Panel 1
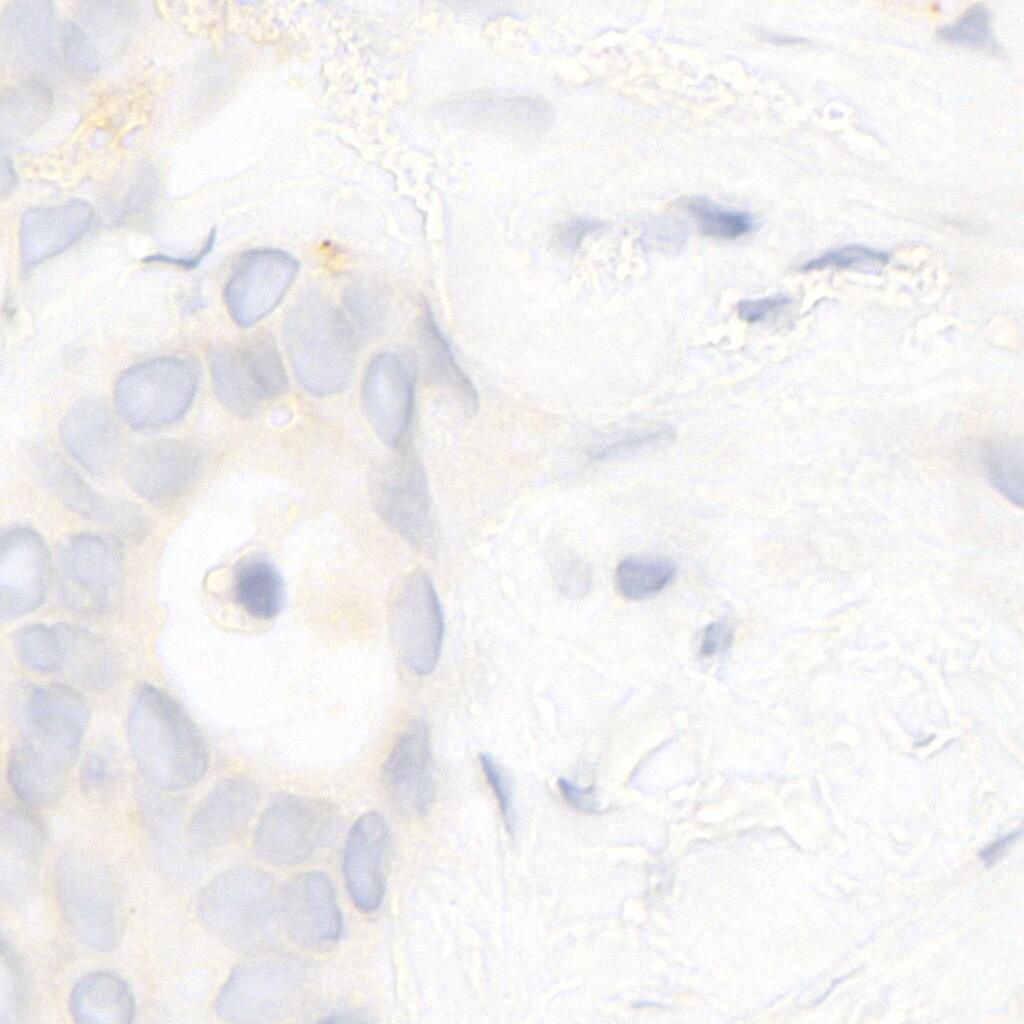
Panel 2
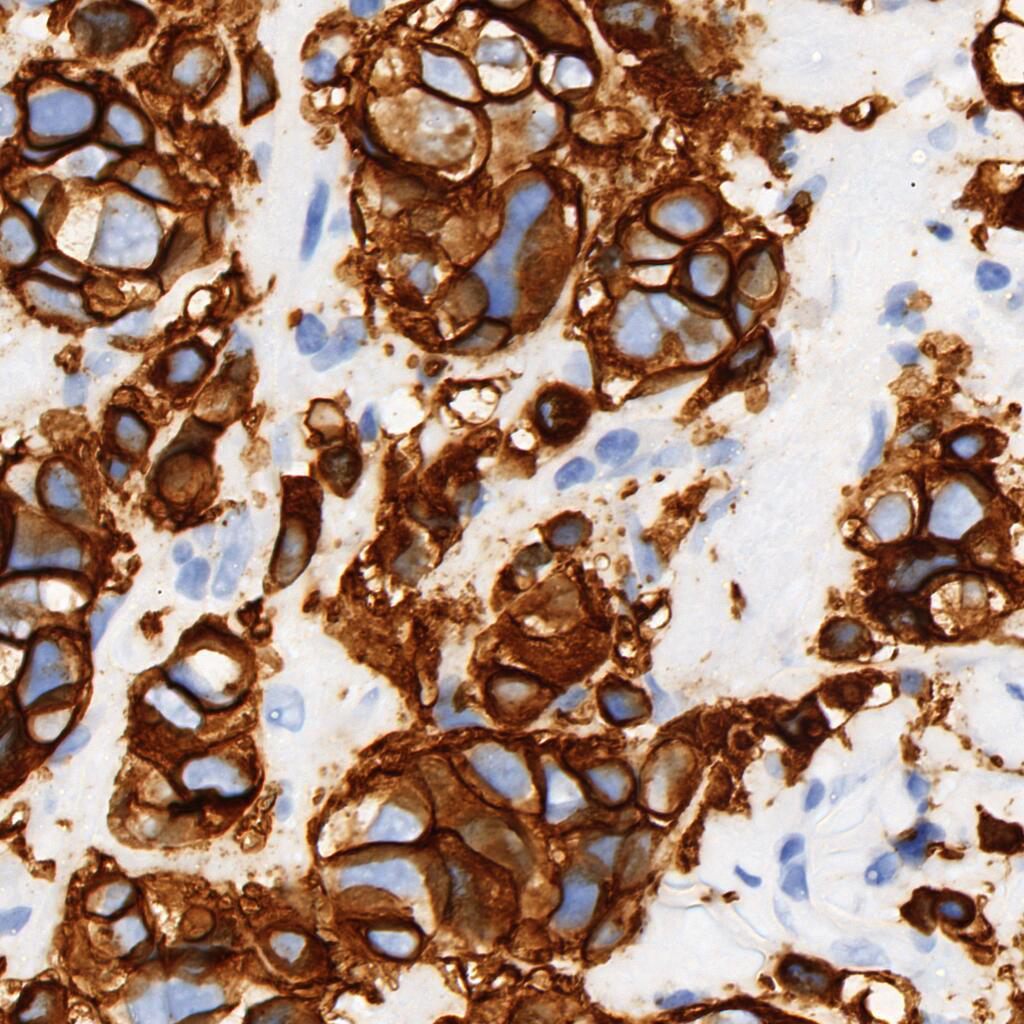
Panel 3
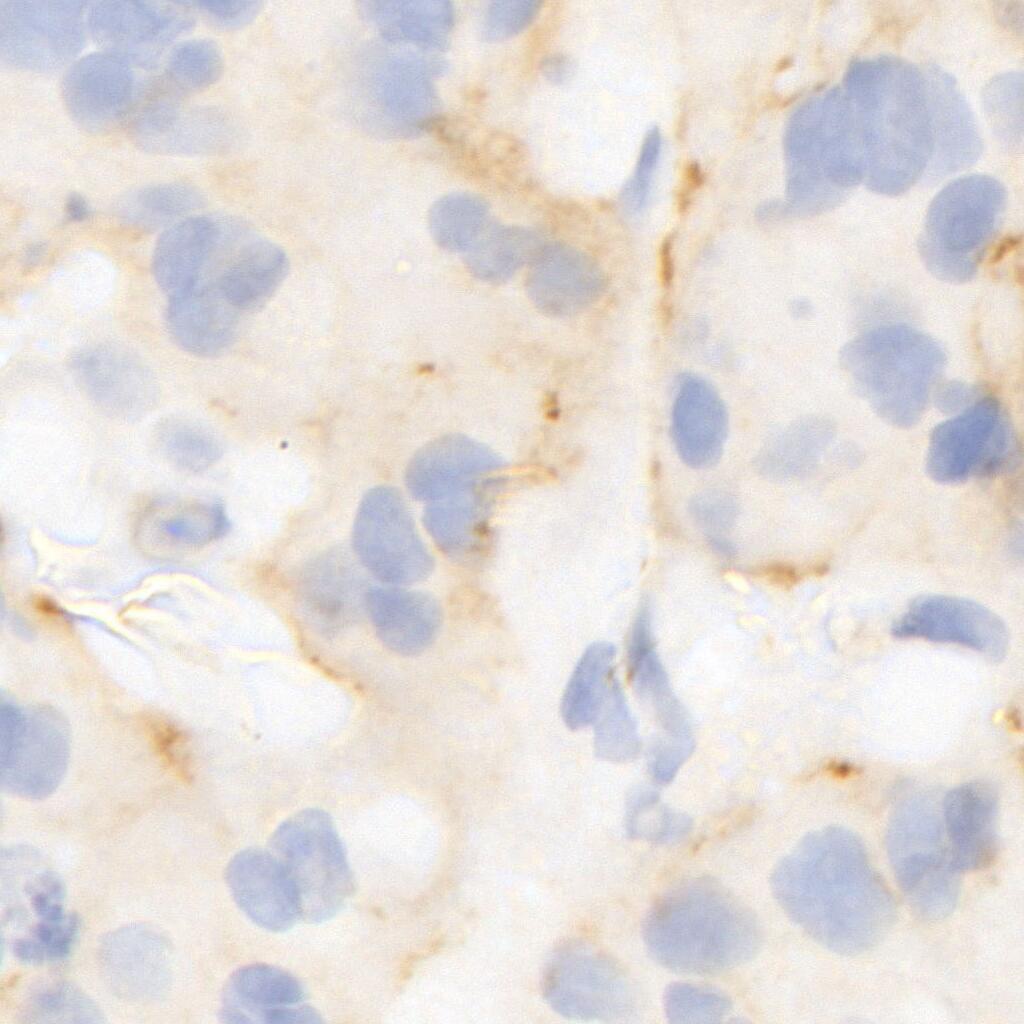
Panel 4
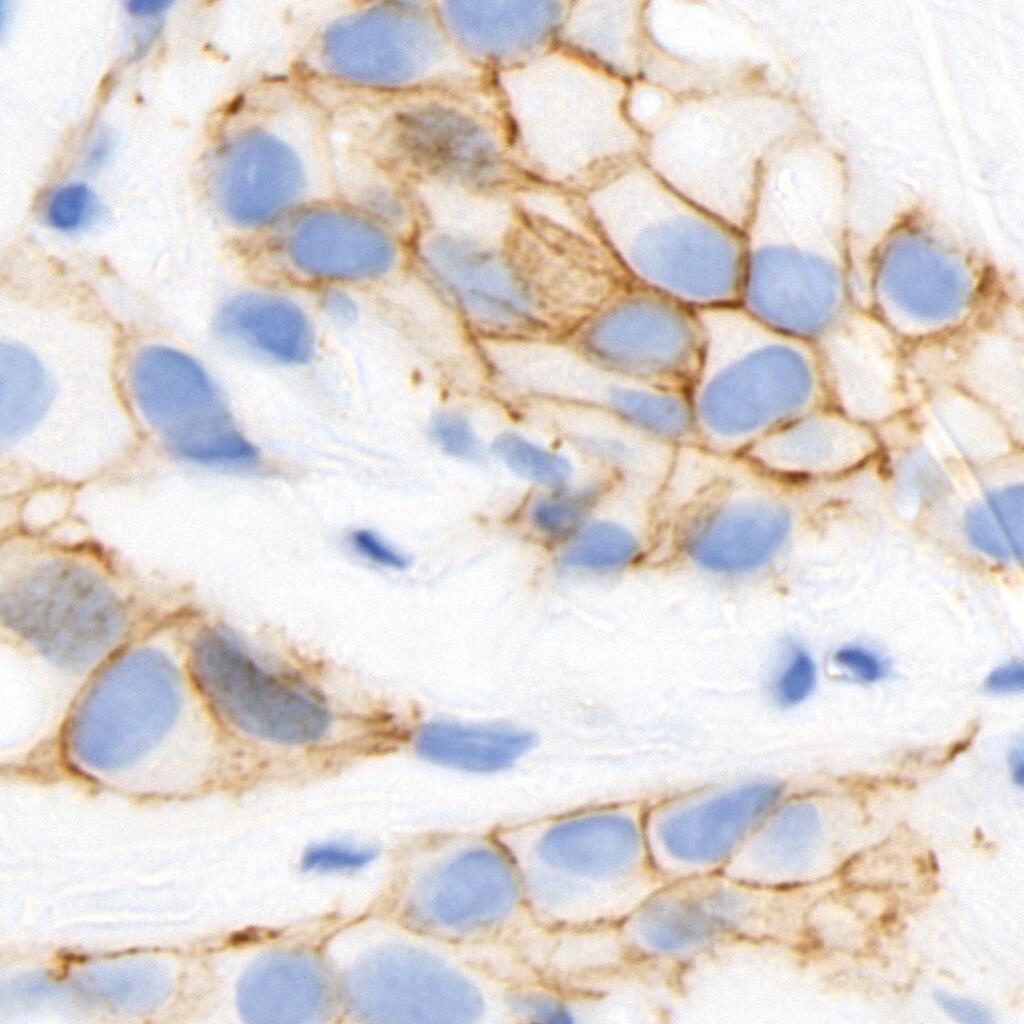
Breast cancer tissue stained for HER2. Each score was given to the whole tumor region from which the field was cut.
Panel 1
Region's HER2 IHC score: 0, negative.
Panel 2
HER2 score of the region: 3+, positive.
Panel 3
The region scores 1+, which is negative.
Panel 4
The region is equivocal for HER2 by immunohistochemistry (score 2+).